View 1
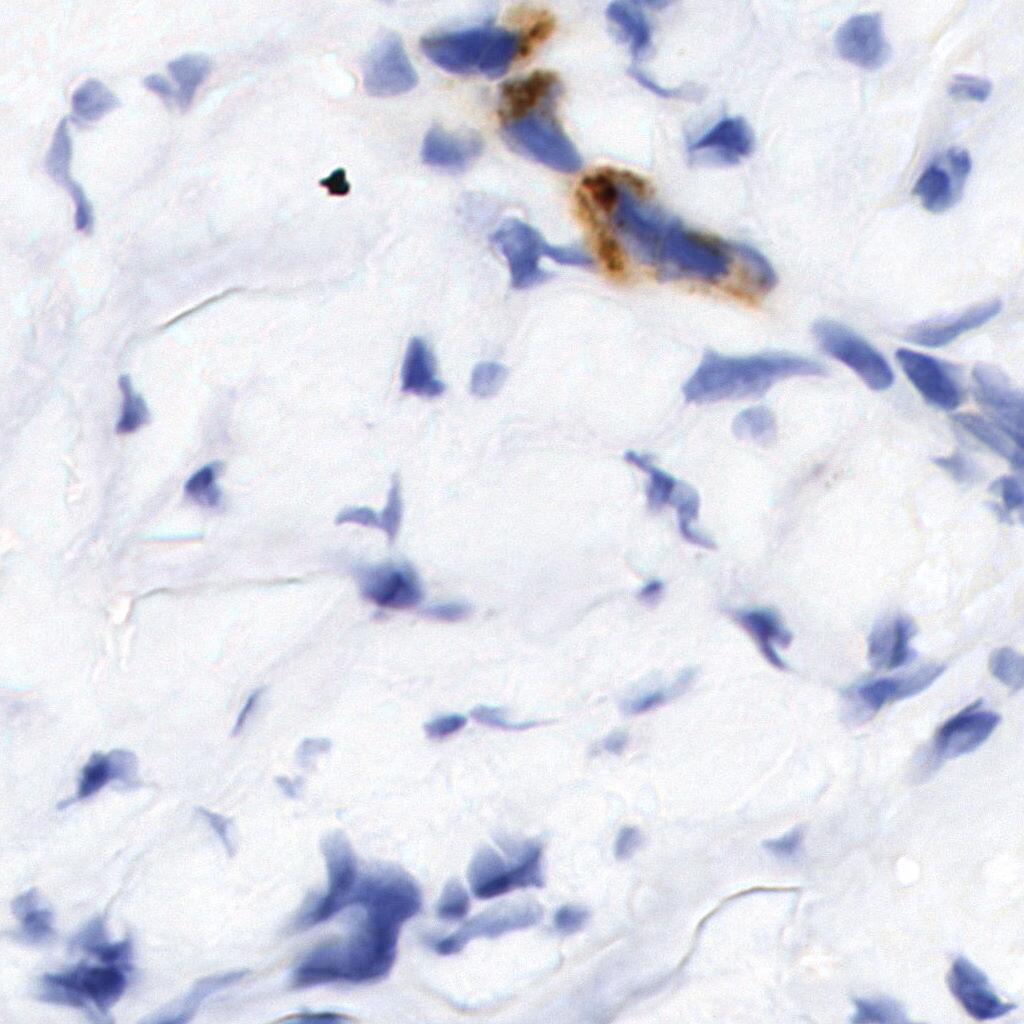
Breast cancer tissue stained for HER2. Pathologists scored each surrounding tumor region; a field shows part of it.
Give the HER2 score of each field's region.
IHC score of the tumor region: 1+ (negative).
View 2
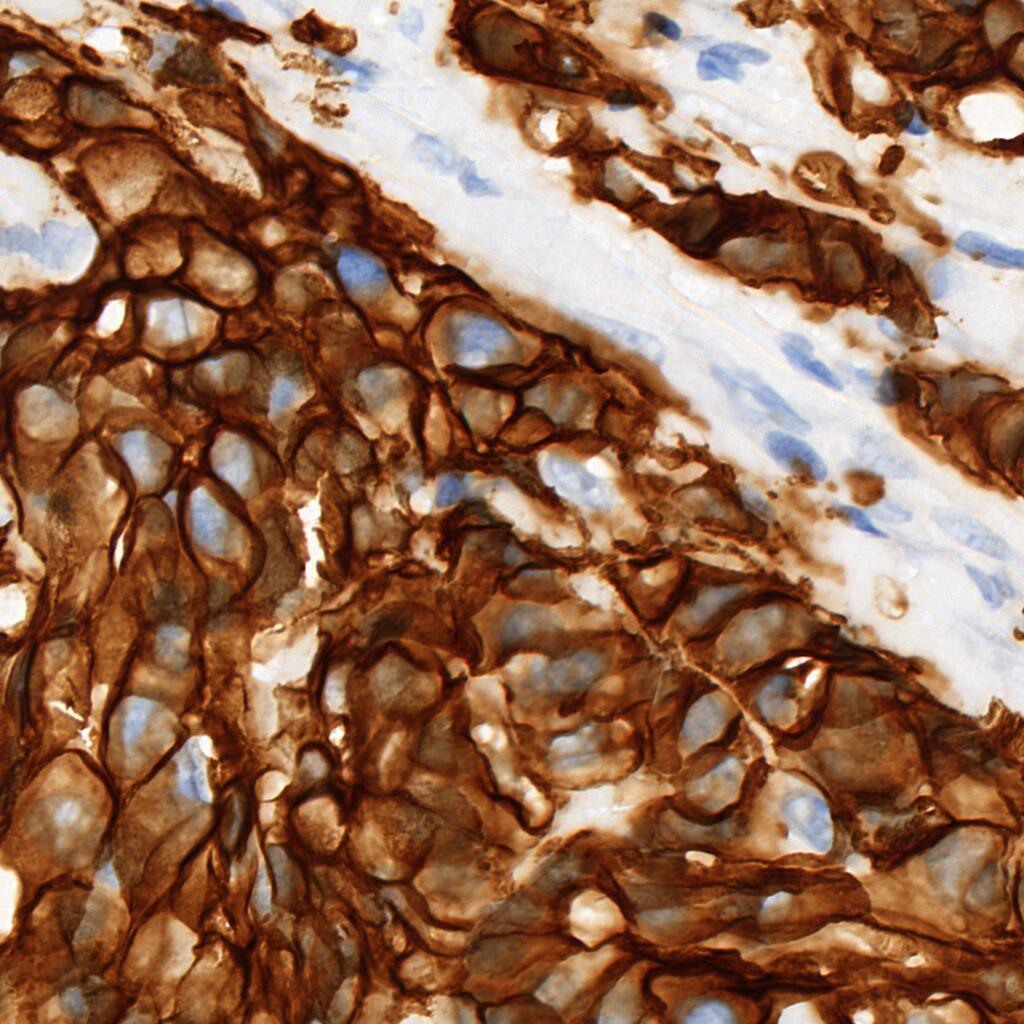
Region's HER2 IHC score: 3+, positive.